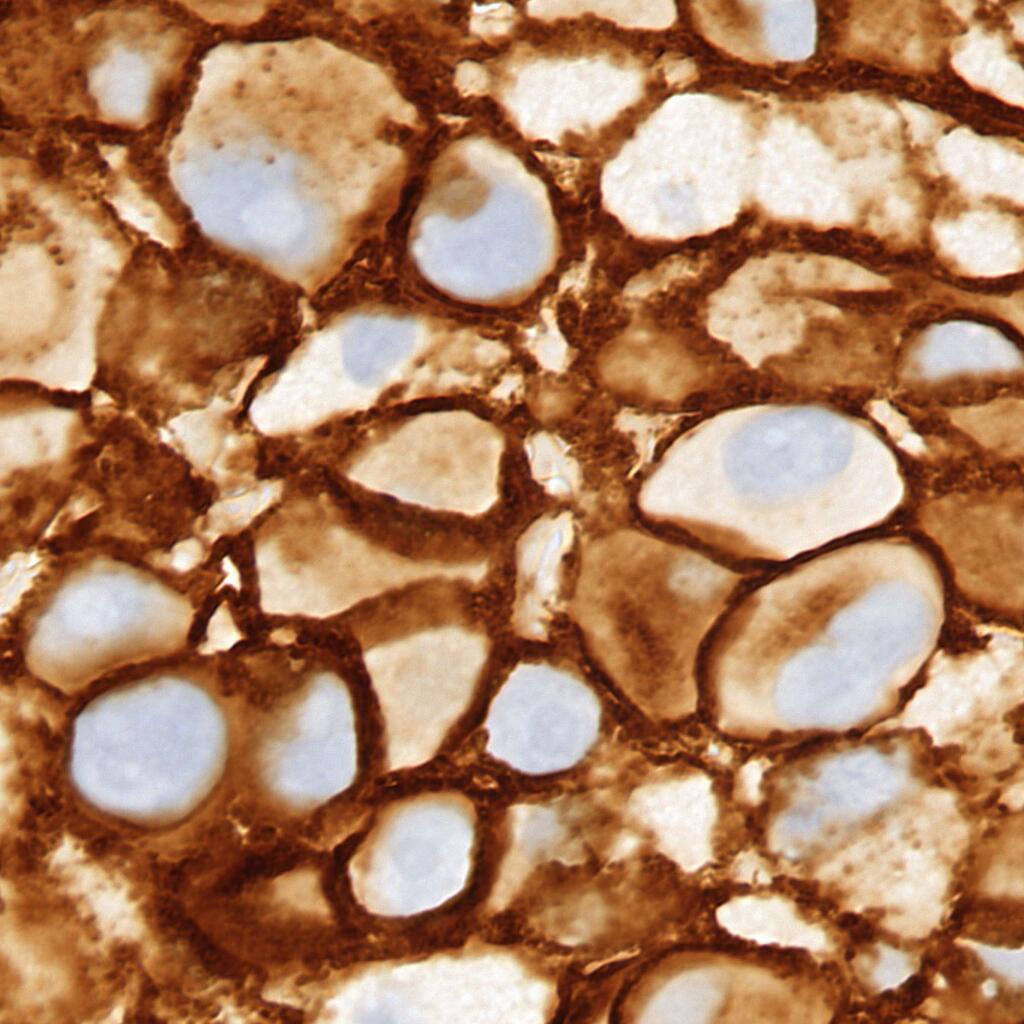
HER2 IHC of a breast tumor.
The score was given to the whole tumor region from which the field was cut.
IHC score of the tumor region: 3+, positive. This score means intense, complete circumferential membrane staining in over 10% of tumor cells.